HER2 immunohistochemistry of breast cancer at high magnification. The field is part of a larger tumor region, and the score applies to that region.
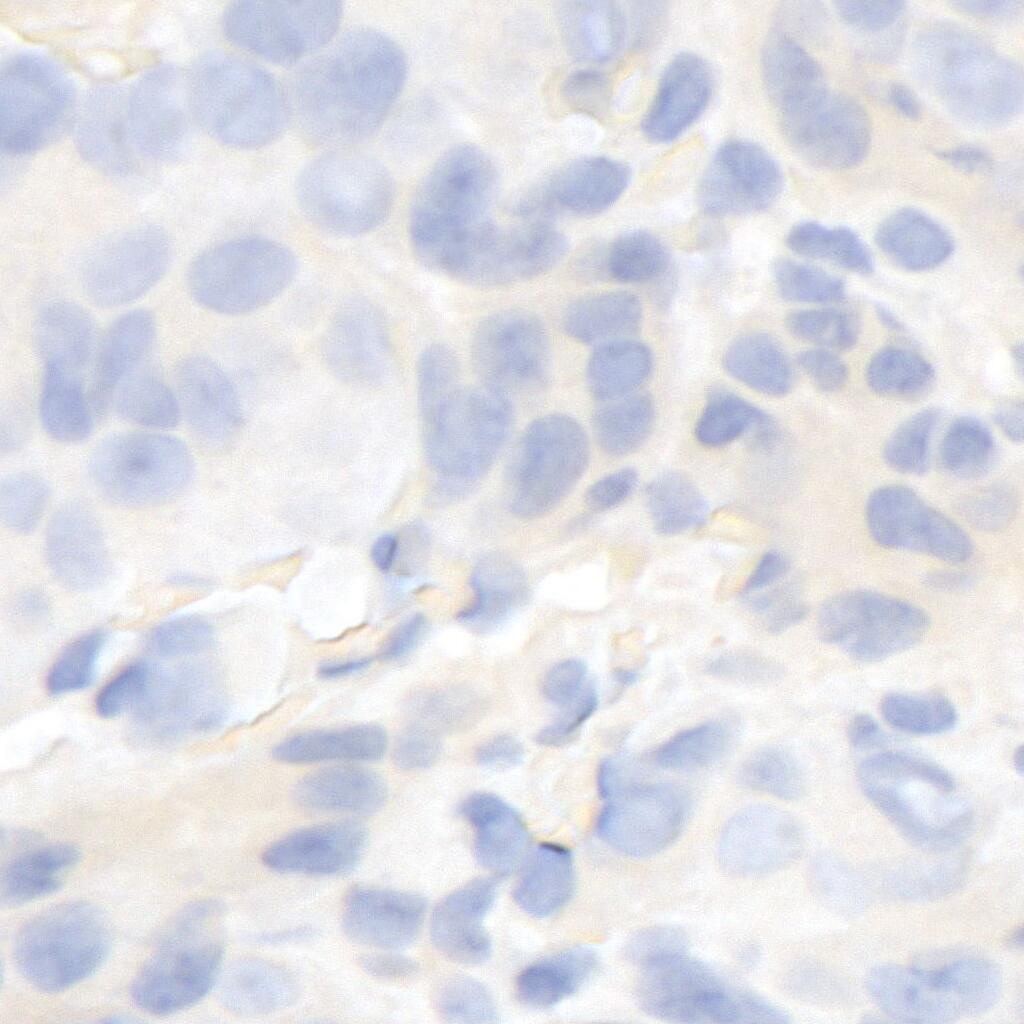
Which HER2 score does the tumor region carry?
HER2 score of the region: 0 (negative). One field does not decide a patient's score, which is read over all tumor cells in the specimen.